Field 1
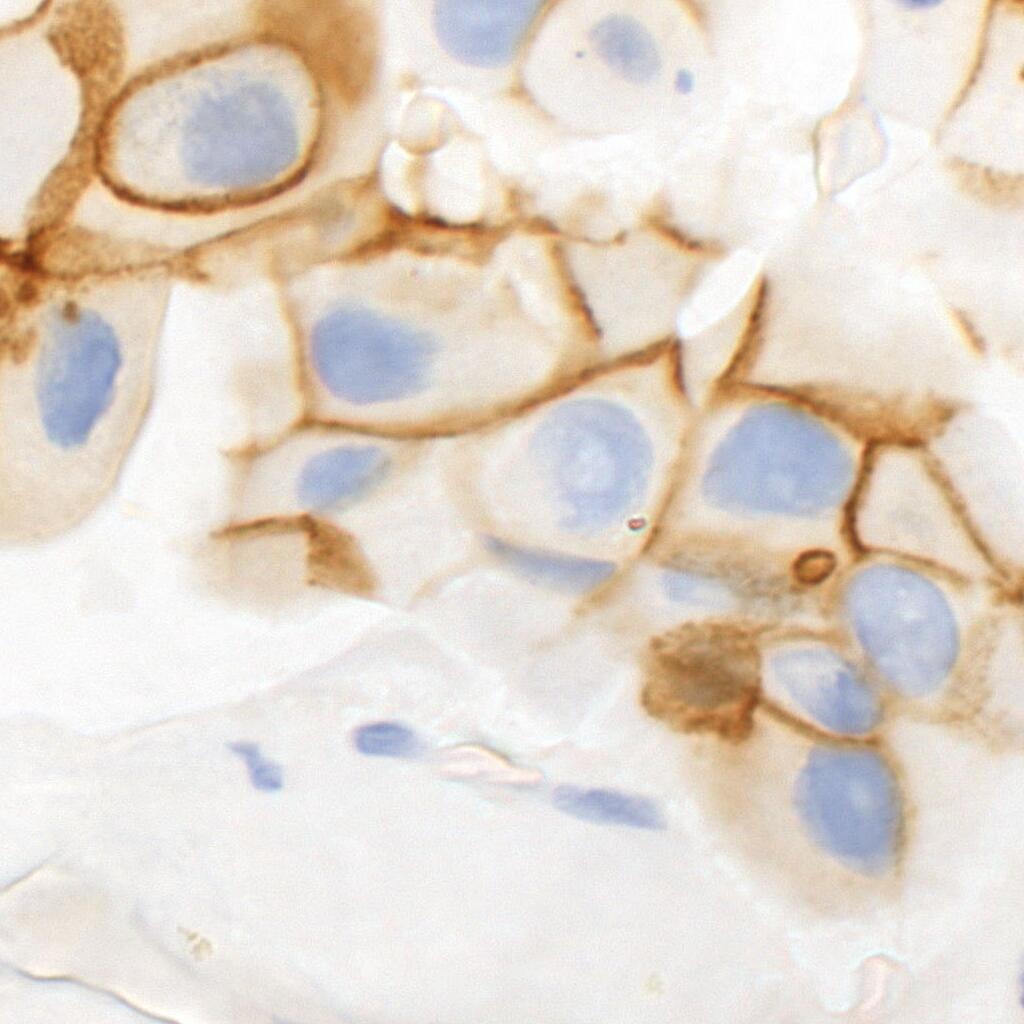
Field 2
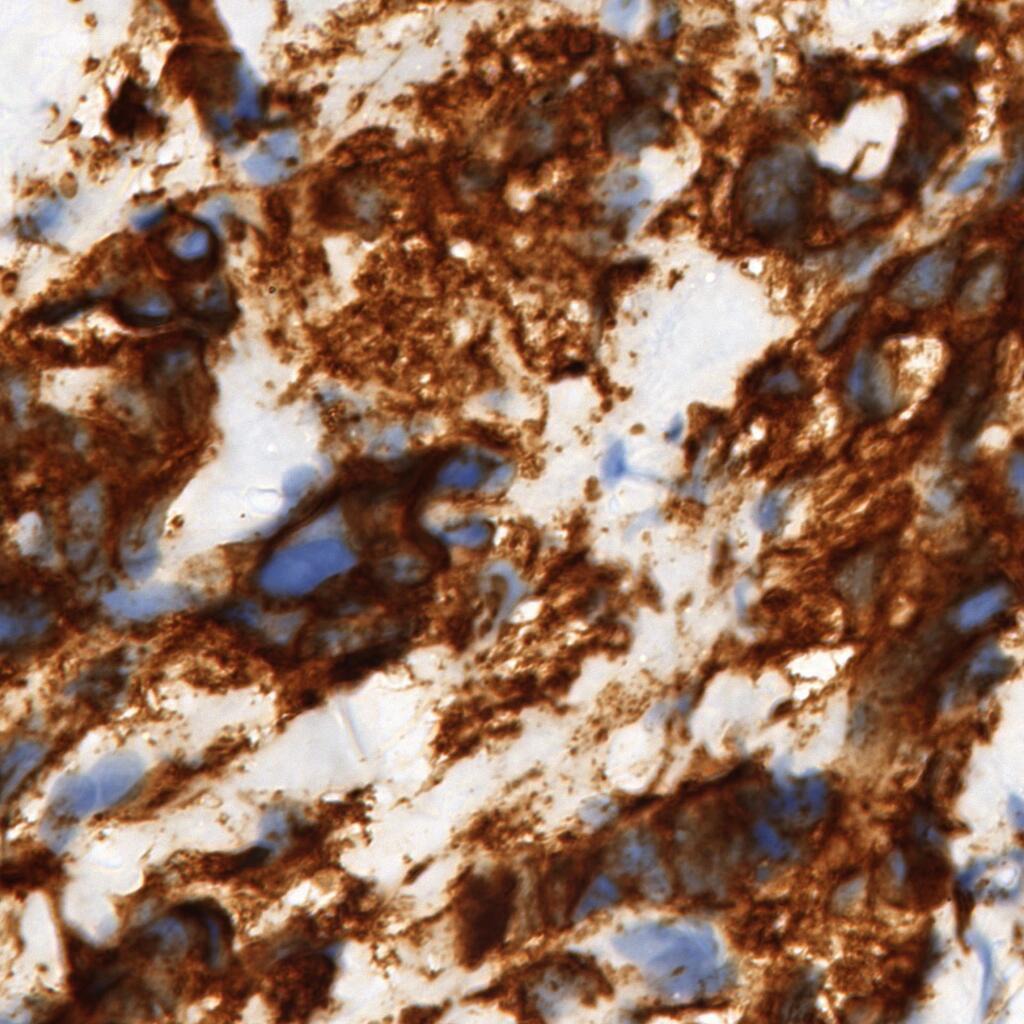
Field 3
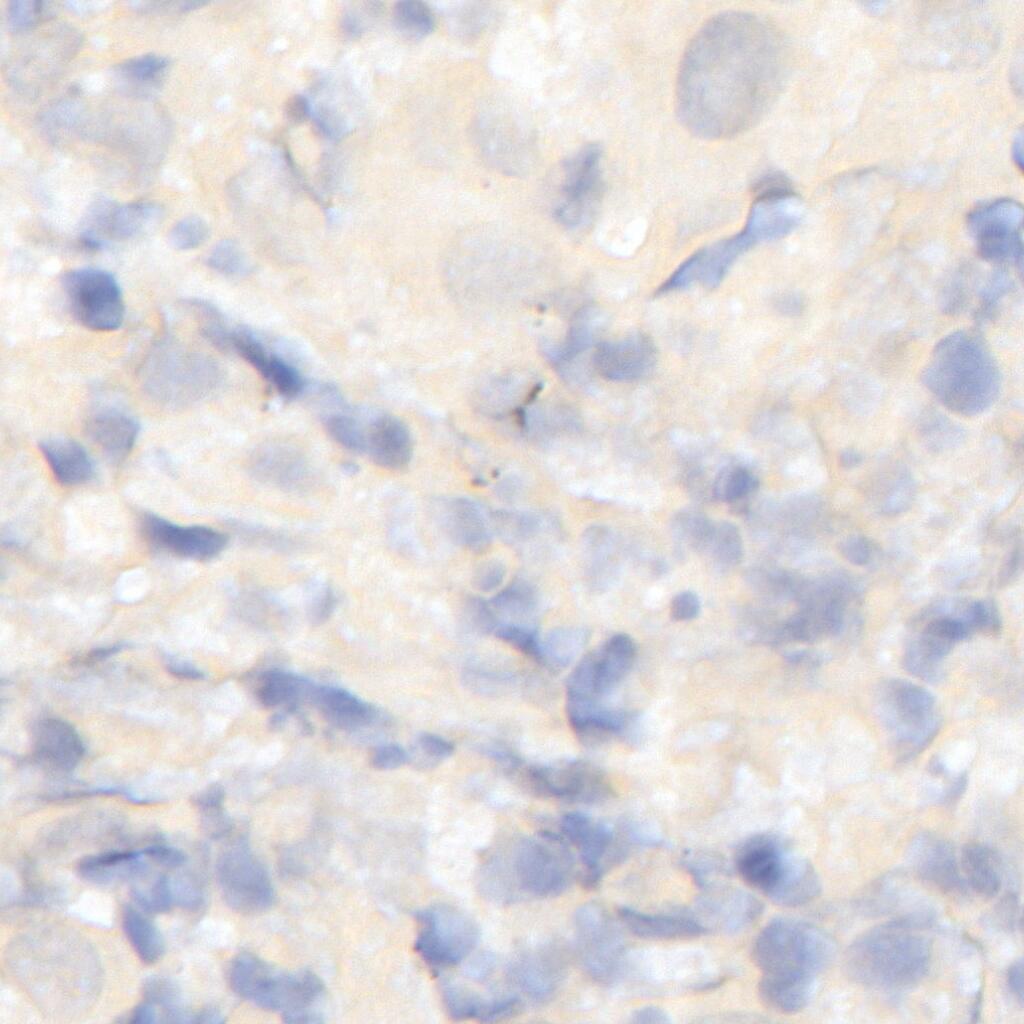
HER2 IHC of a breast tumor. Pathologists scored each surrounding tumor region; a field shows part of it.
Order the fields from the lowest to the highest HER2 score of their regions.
Field 3 (0), Field 1 (2+), Field 2 (3+).
Field 1: equivocal.
Field 2: positive.
Field 3: negative.